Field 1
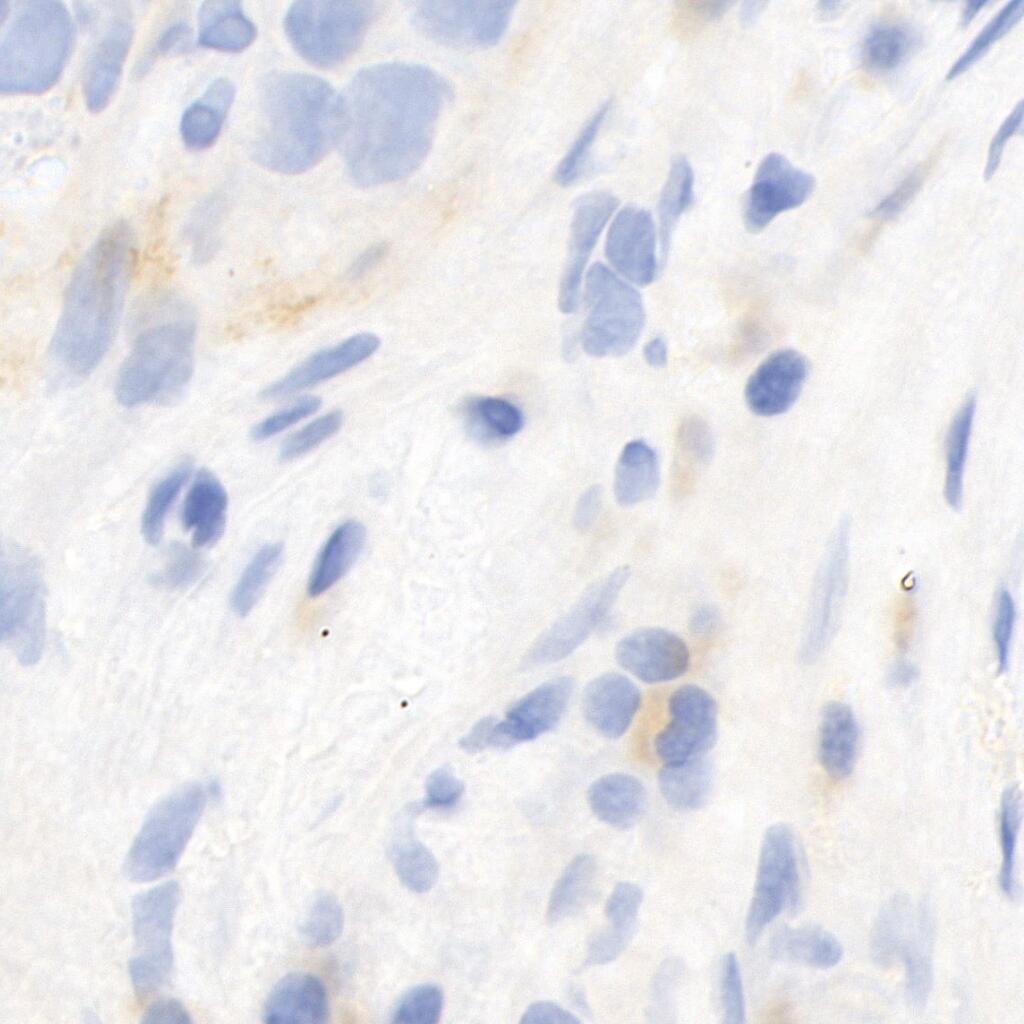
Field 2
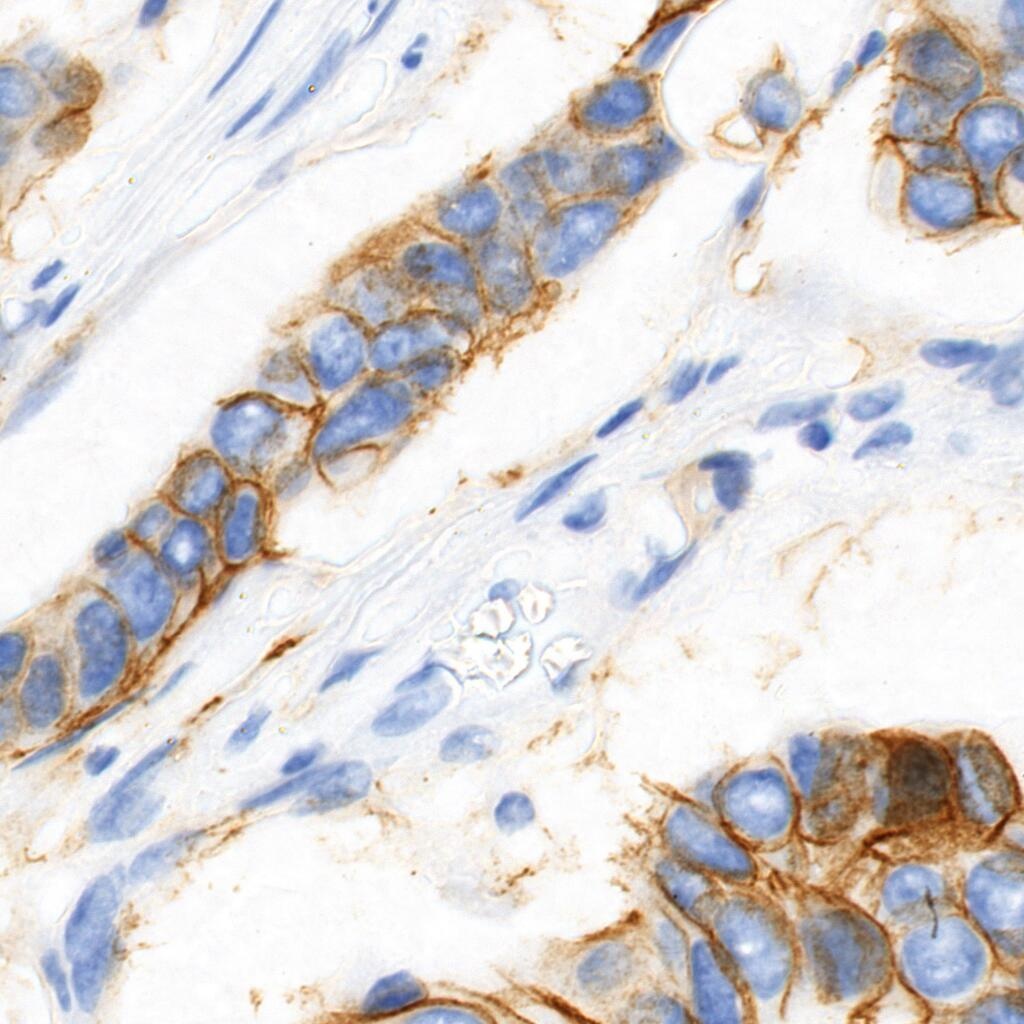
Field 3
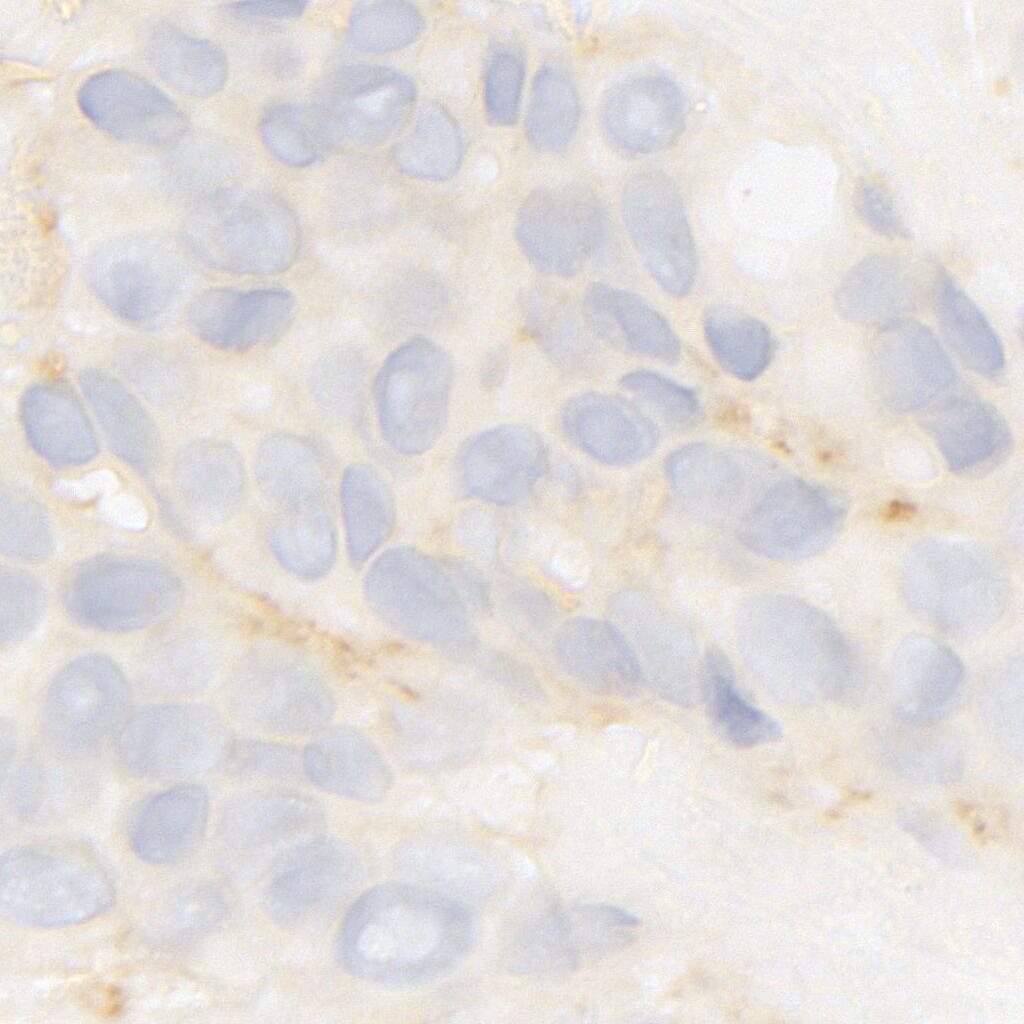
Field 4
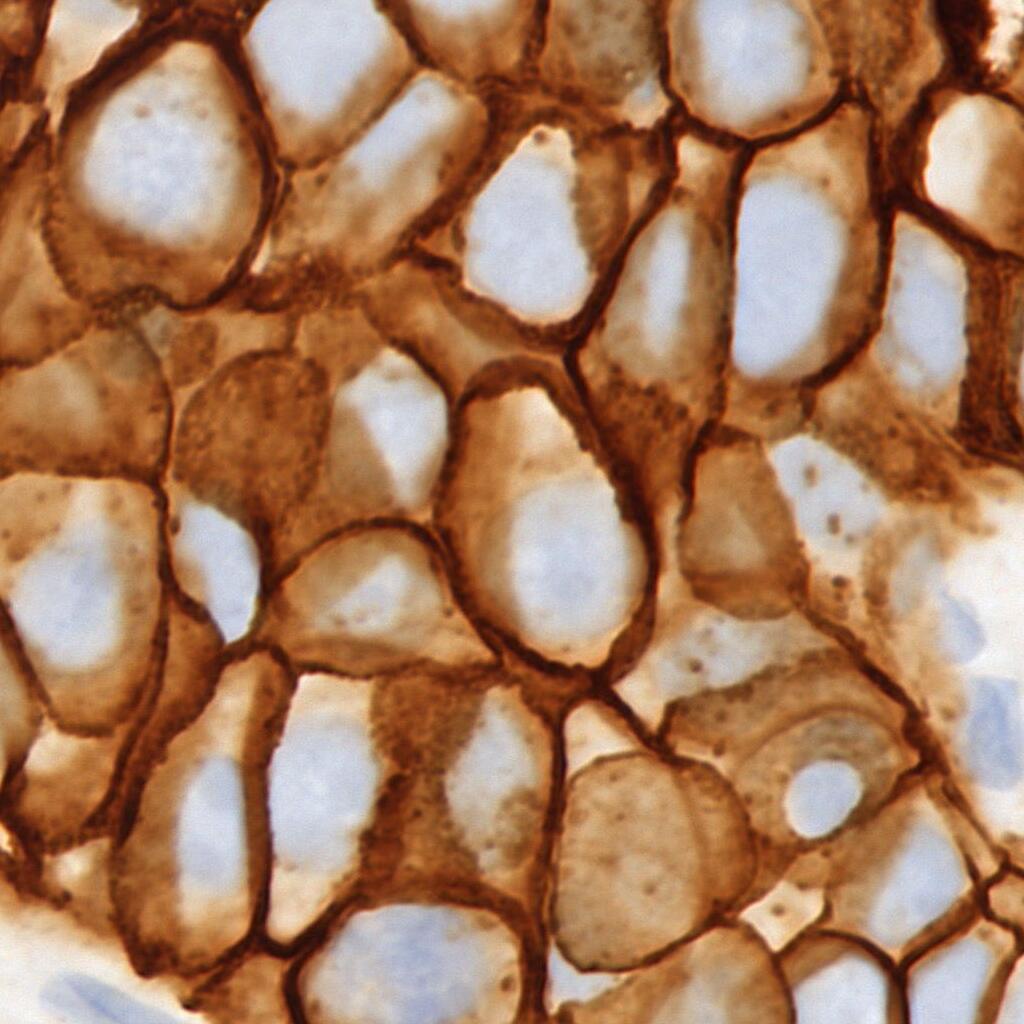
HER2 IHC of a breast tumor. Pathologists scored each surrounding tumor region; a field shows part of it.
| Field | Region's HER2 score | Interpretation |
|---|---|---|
| 1 | 0 | negative |
| 2 | 2+ | equivocal |
| 3 | 0 | negative |
| 4 | 3+ | positive |